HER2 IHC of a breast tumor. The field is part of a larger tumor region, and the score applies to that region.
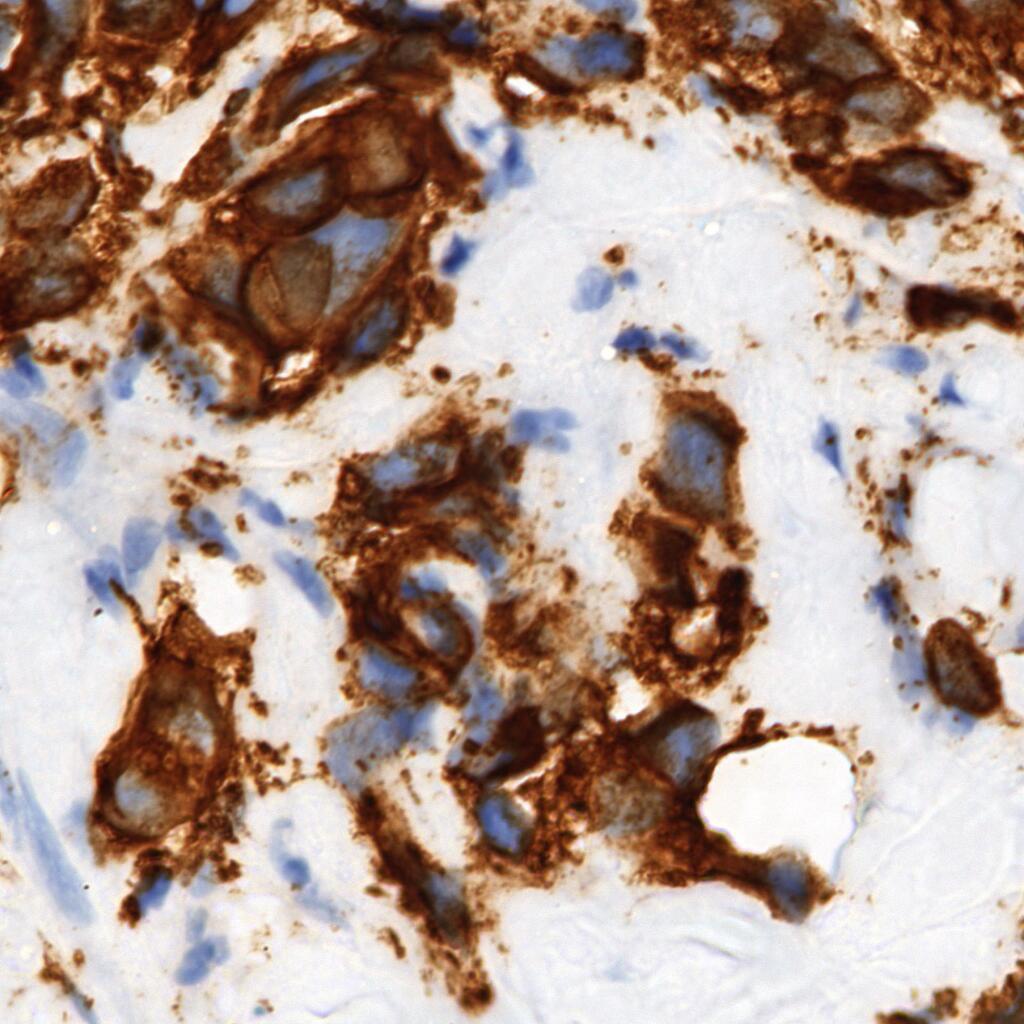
{"region_her2_ihc_score": "3+", "interpretation": "positive"}